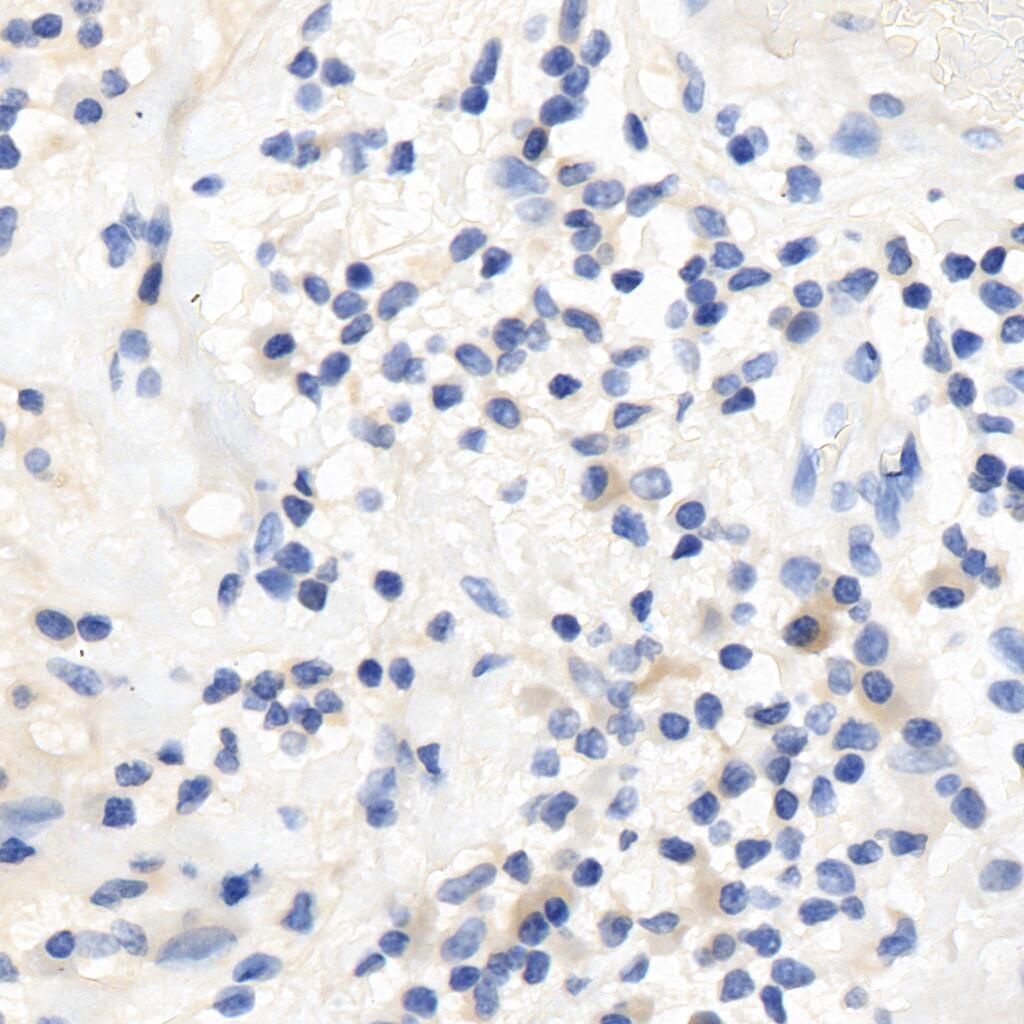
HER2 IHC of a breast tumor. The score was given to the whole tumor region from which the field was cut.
Region's HER2 IHC score: 0
Interpretation: negative